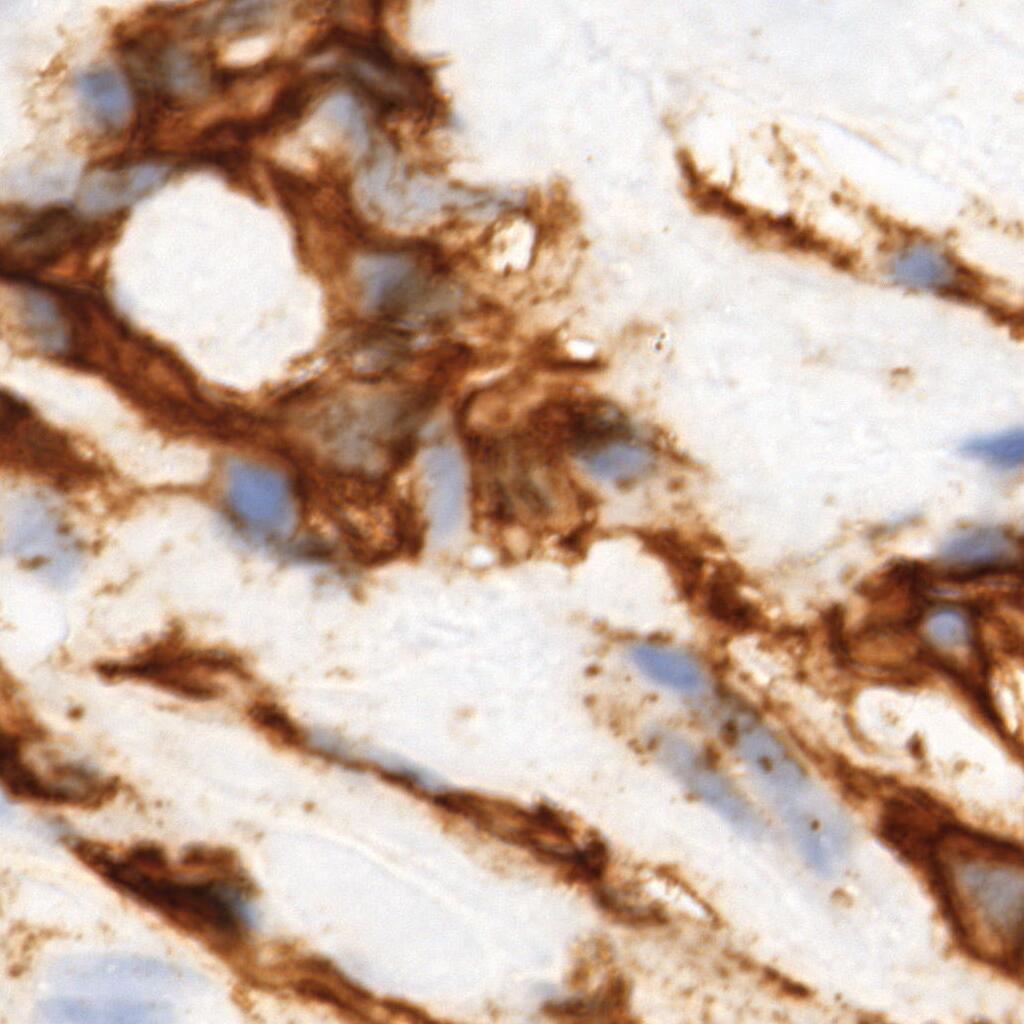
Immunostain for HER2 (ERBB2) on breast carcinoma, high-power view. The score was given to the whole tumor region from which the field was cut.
{"region_her2_score": "3+", "interpretation": "positive"}